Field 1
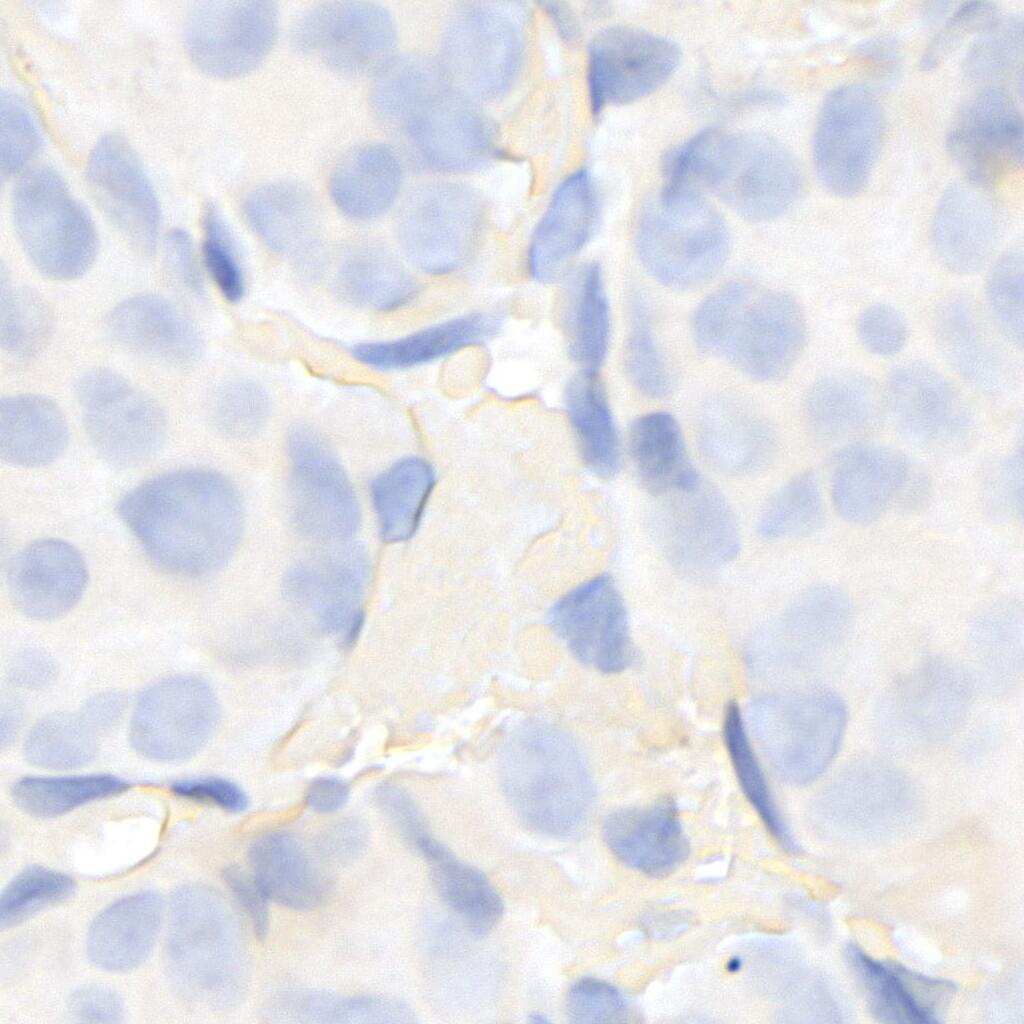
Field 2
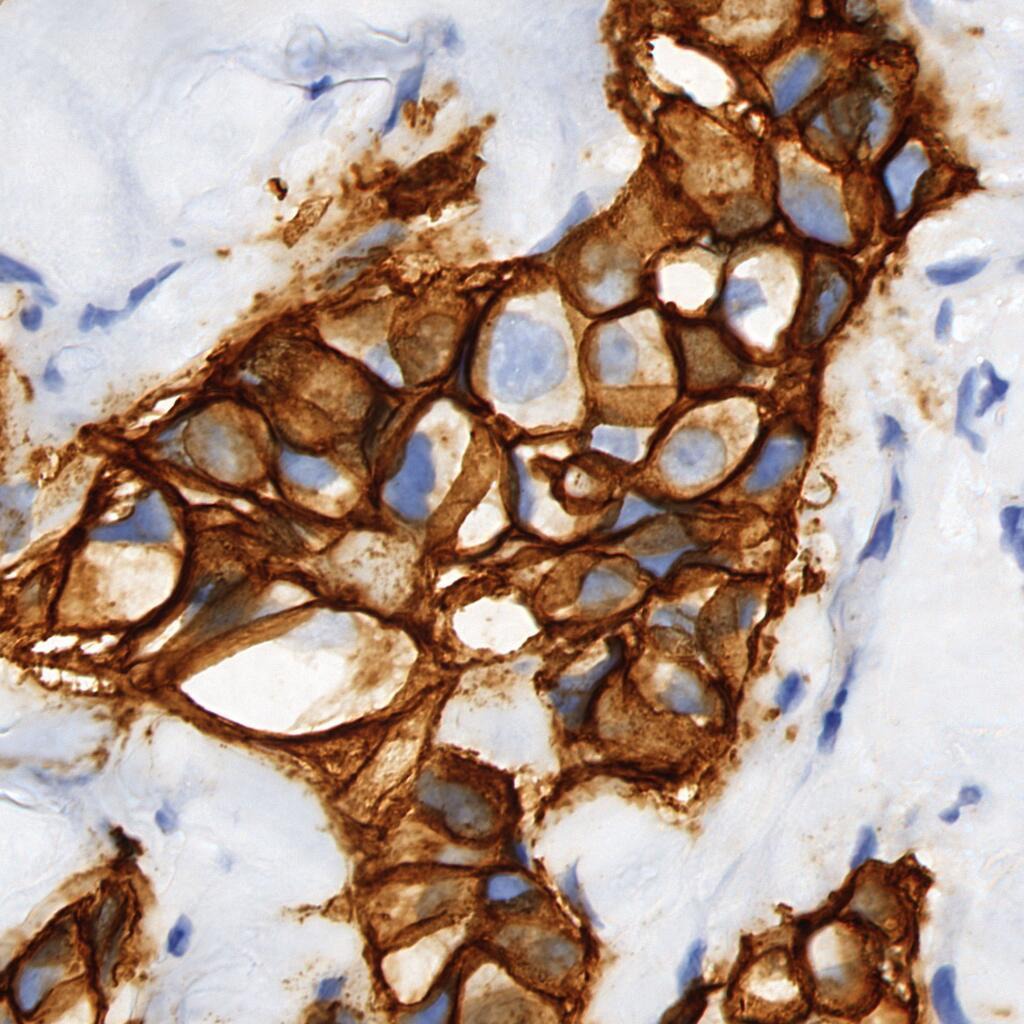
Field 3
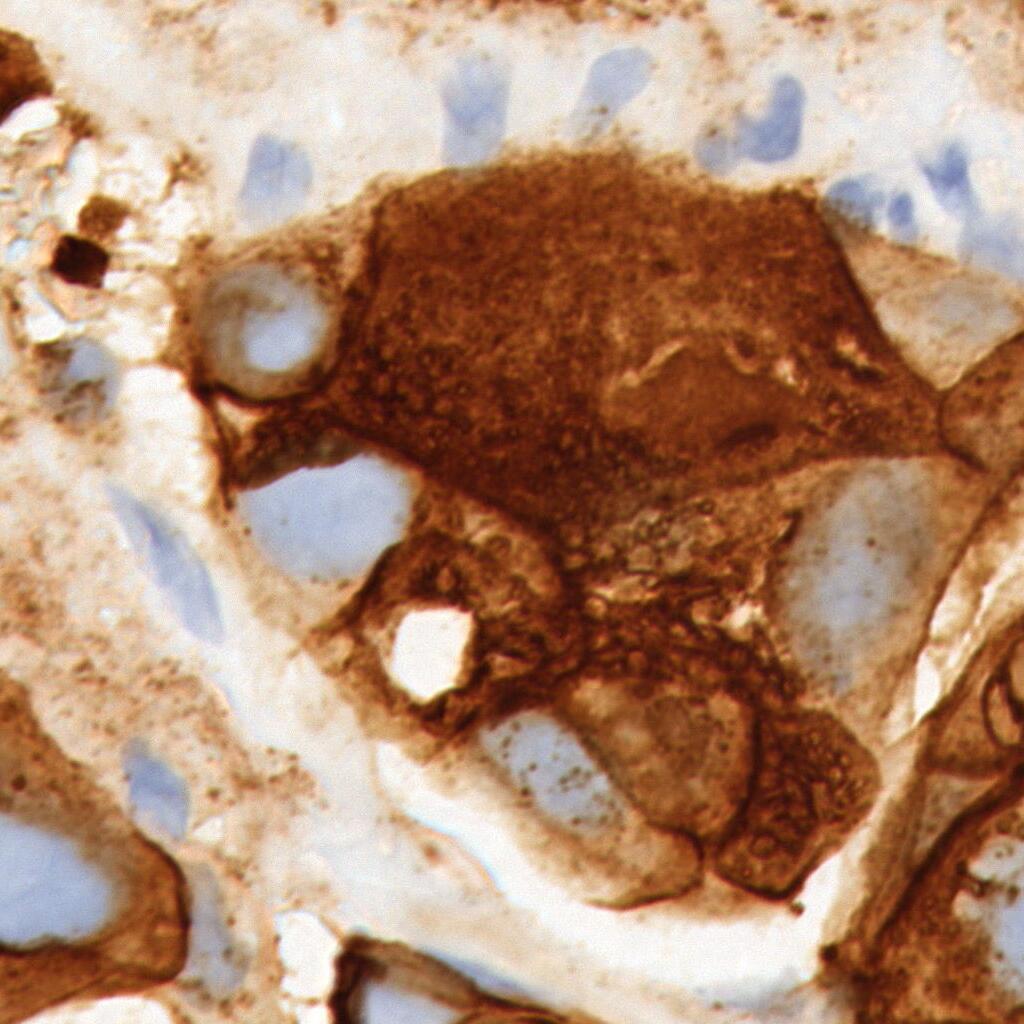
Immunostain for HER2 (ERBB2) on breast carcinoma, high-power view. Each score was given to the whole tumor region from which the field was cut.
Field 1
{"region_her2_ihc_score": "0", "interpretation": "negative"}
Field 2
{"region_her2_ihc_score": "3+", "interpretation": "positive"}
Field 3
{"region_her2_ihc_score": "3+", "interpretation": "positive"}